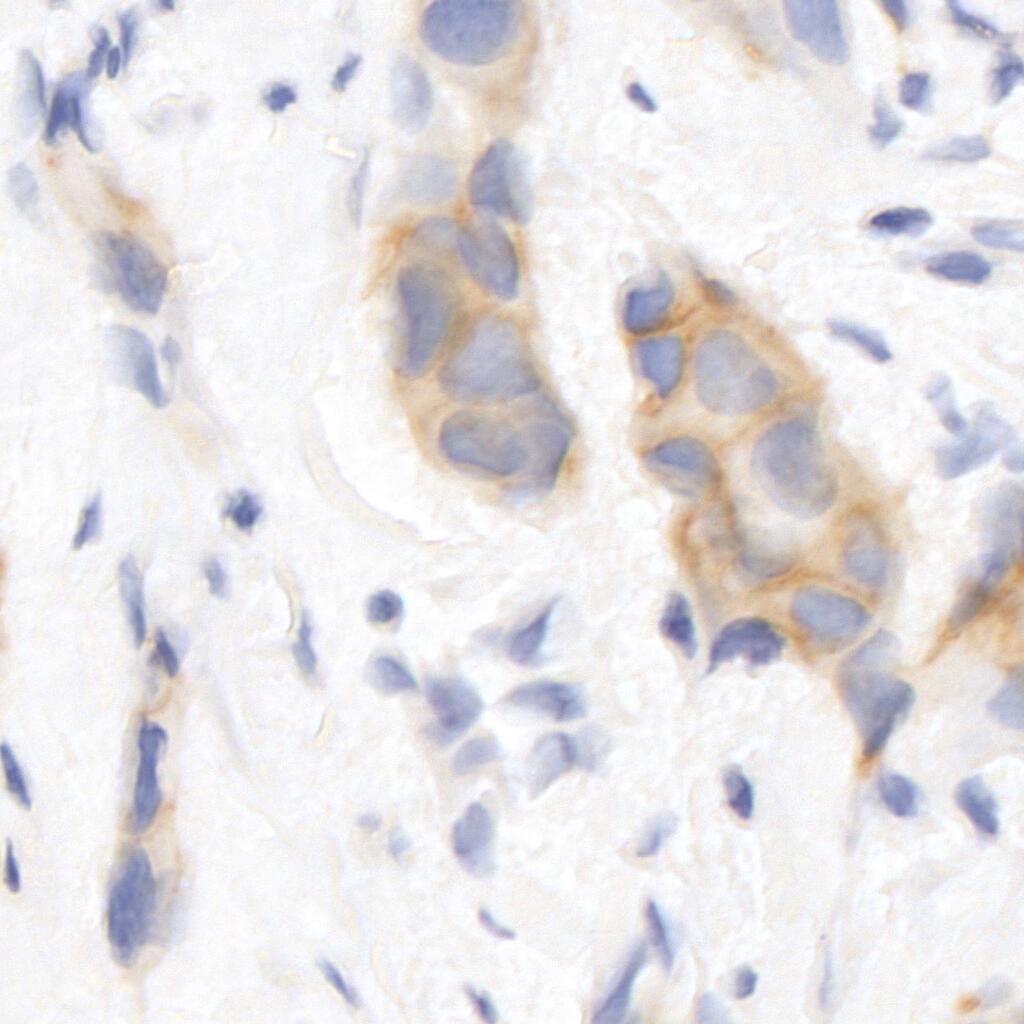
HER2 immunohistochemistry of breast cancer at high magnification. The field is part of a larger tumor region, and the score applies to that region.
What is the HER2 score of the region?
IHC score of the tumor region: 1+, negative.